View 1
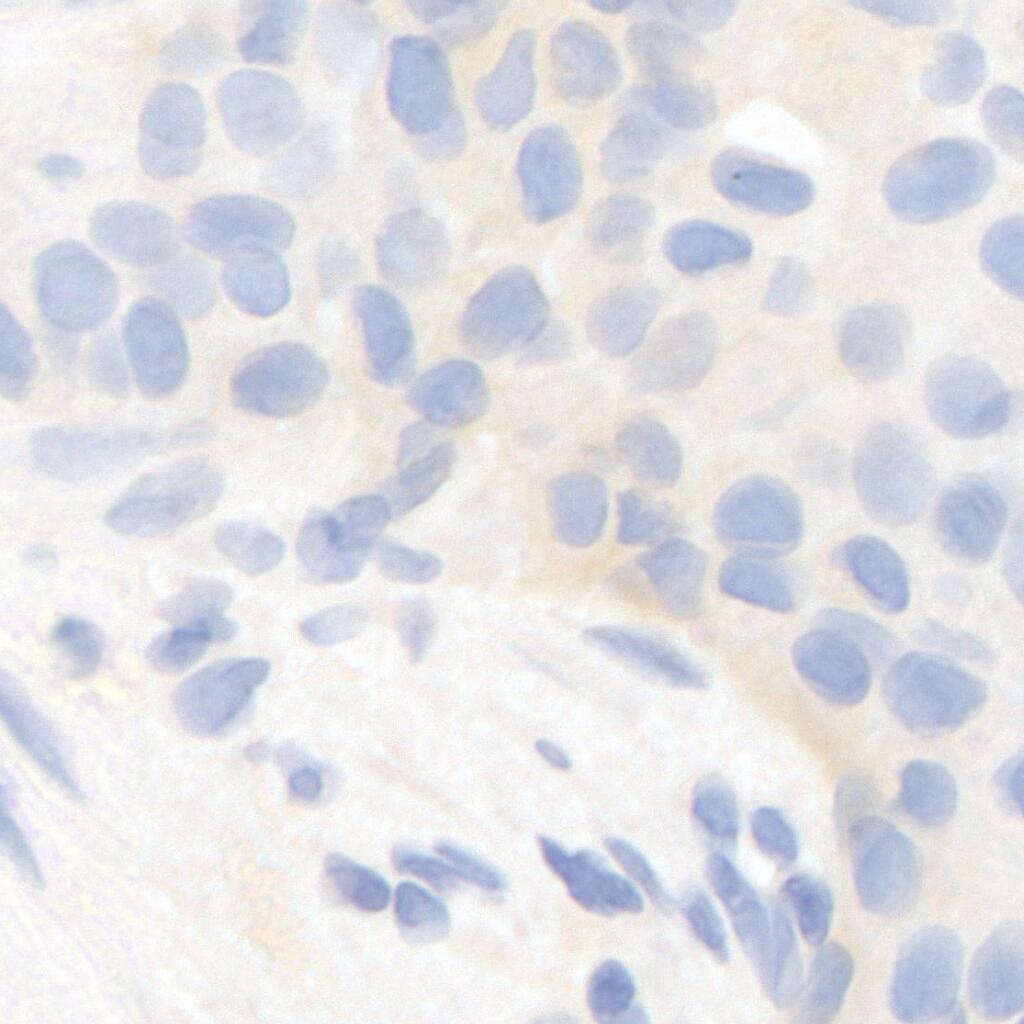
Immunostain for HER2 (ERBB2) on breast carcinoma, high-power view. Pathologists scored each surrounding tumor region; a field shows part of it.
{"region_her2_ihc_score": "0", "interpretation": "negative"}
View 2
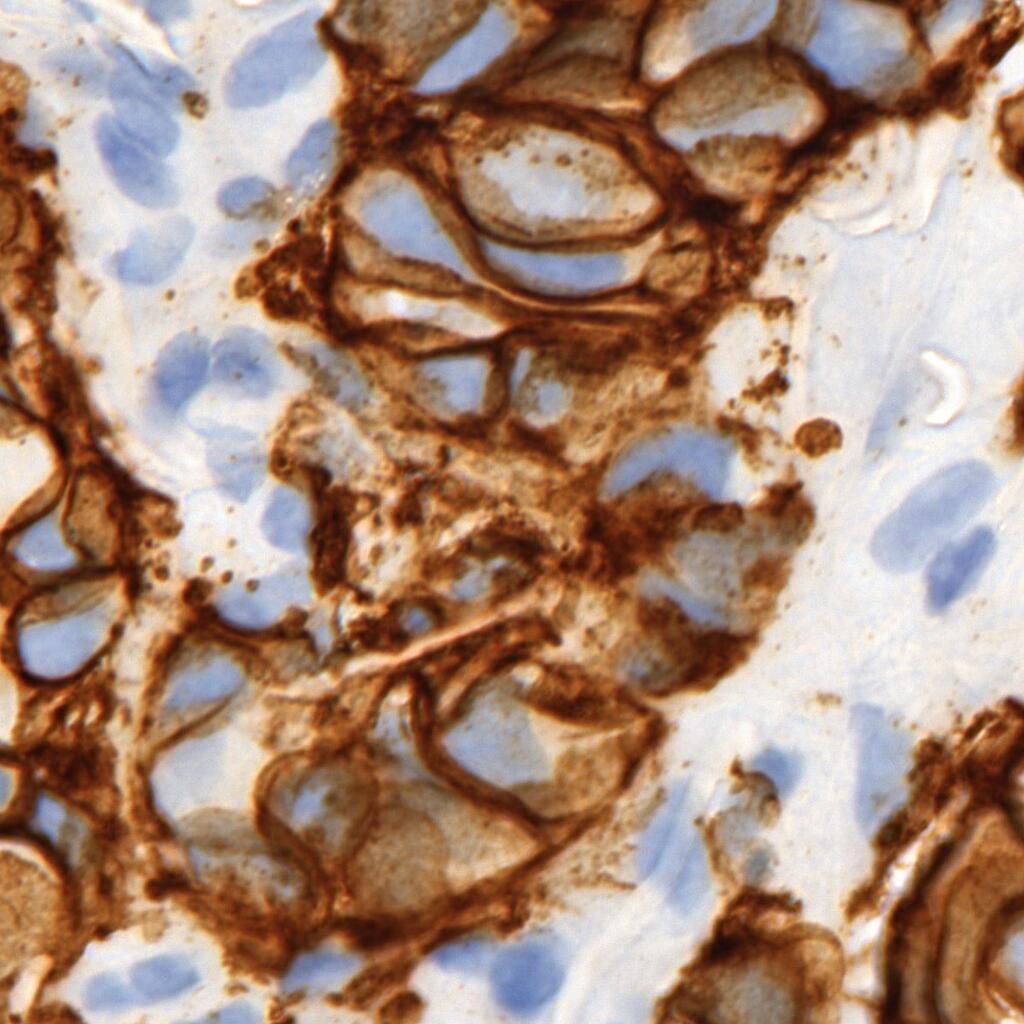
{"region_her2_ihc_score": "3+", "interpretation": "positive"}
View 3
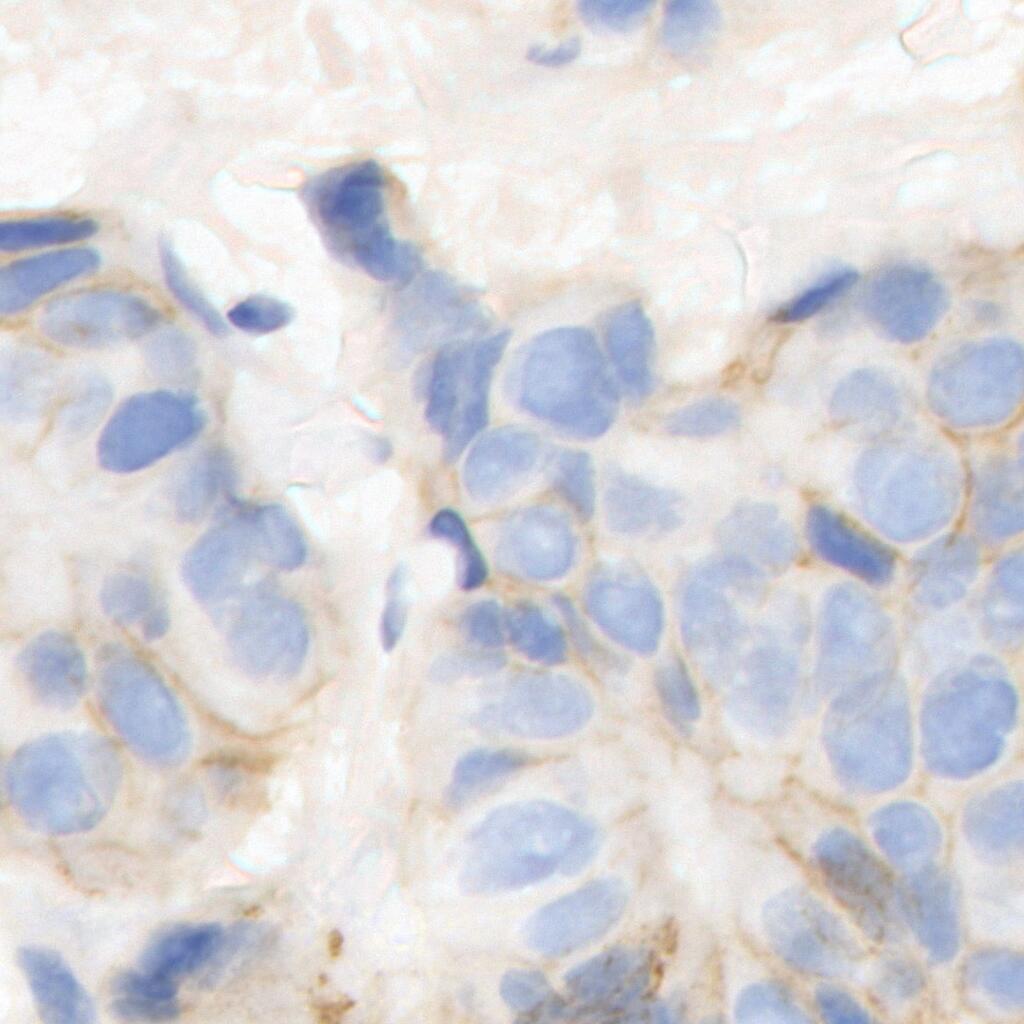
{"region_her2_score": "1+", "interpretation": "negative"}